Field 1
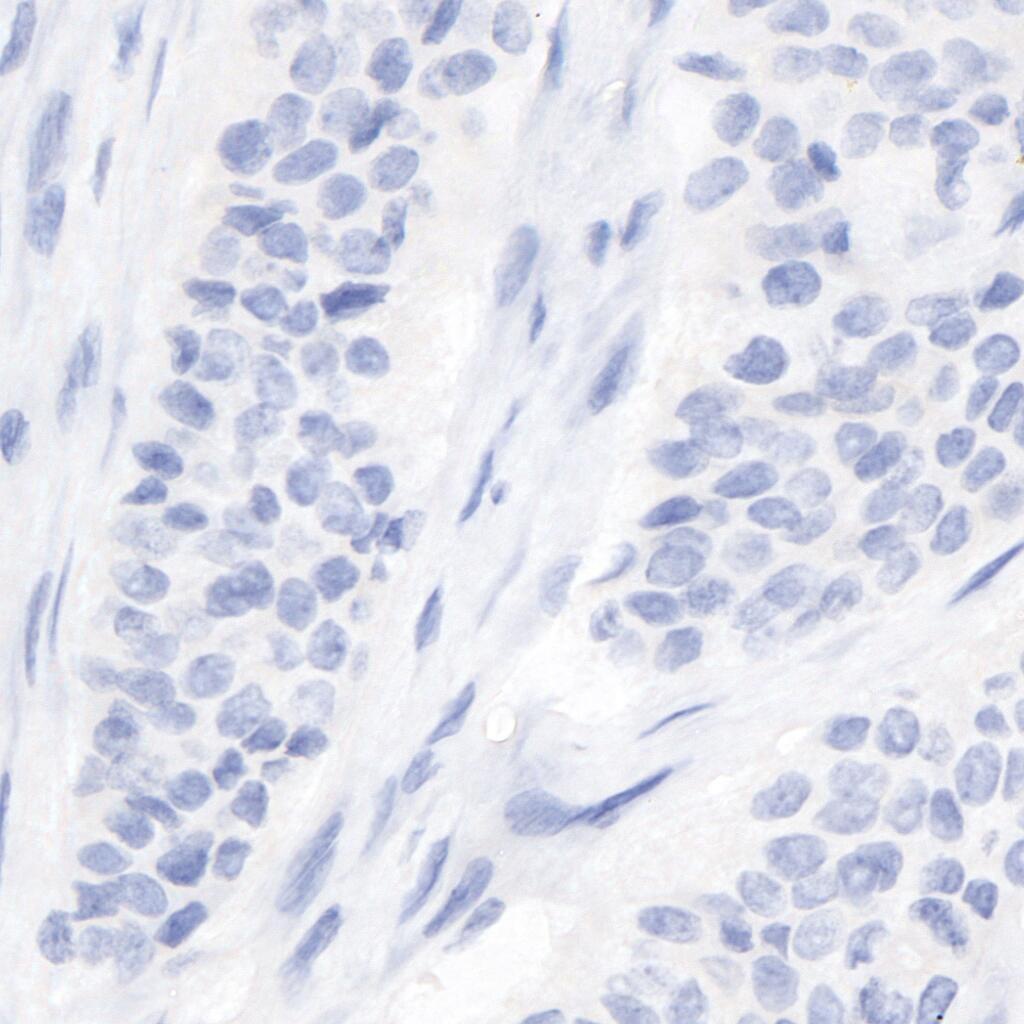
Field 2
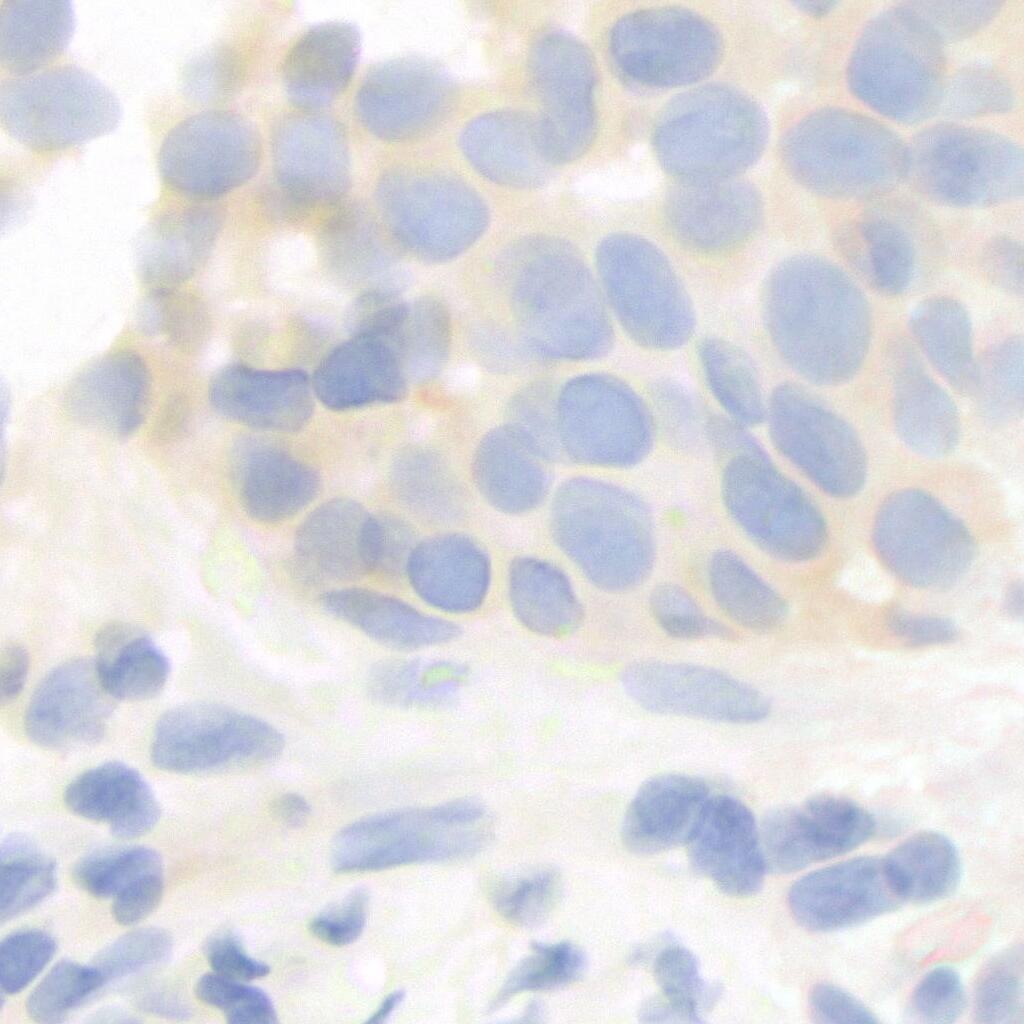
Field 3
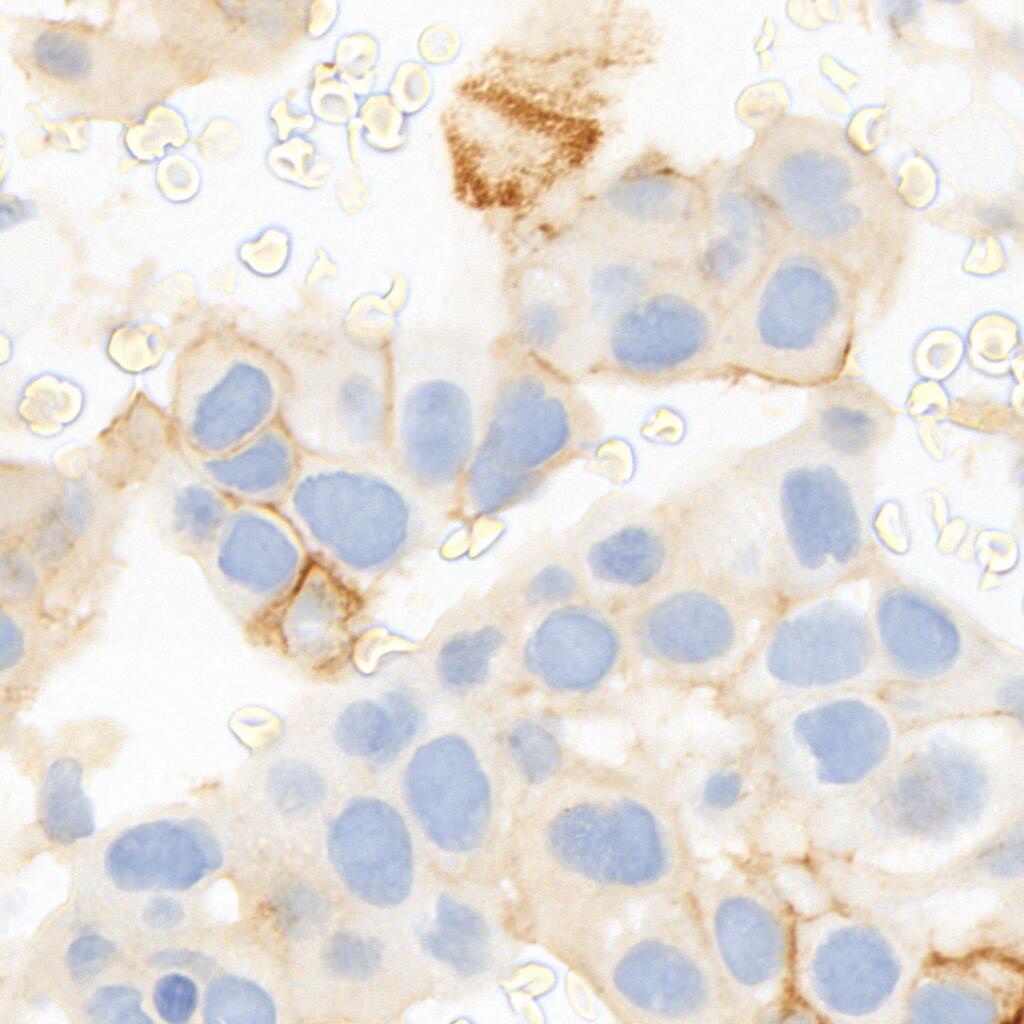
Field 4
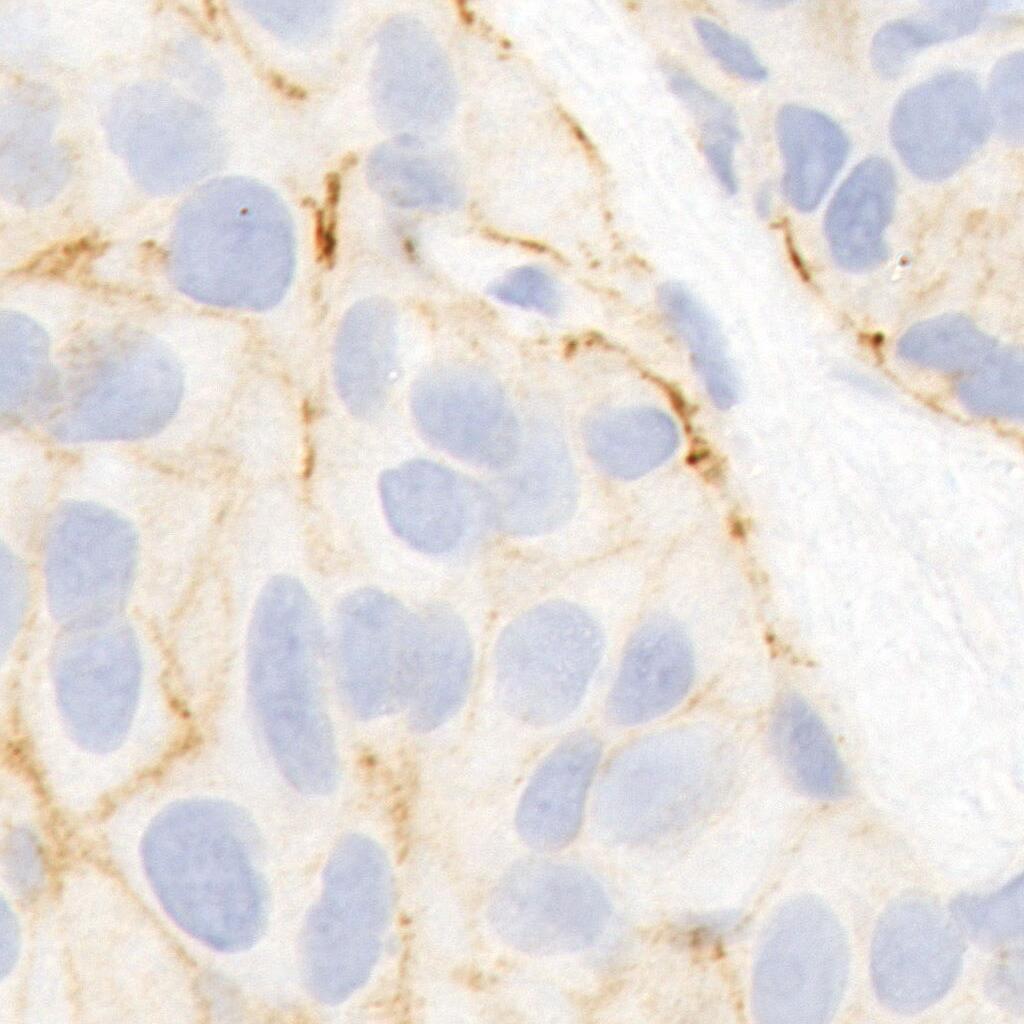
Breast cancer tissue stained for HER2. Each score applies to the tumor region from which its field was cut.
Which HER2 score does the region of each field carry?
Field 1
The region scores 0, which is negative.
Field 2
HER2 score of the region: 0, negative.
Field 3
IHC score of the tumor region: 1+, negative. This score means faint or weak, incomplete membrane staining.
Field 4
Region's HER2 IHC score: 1+, negative.